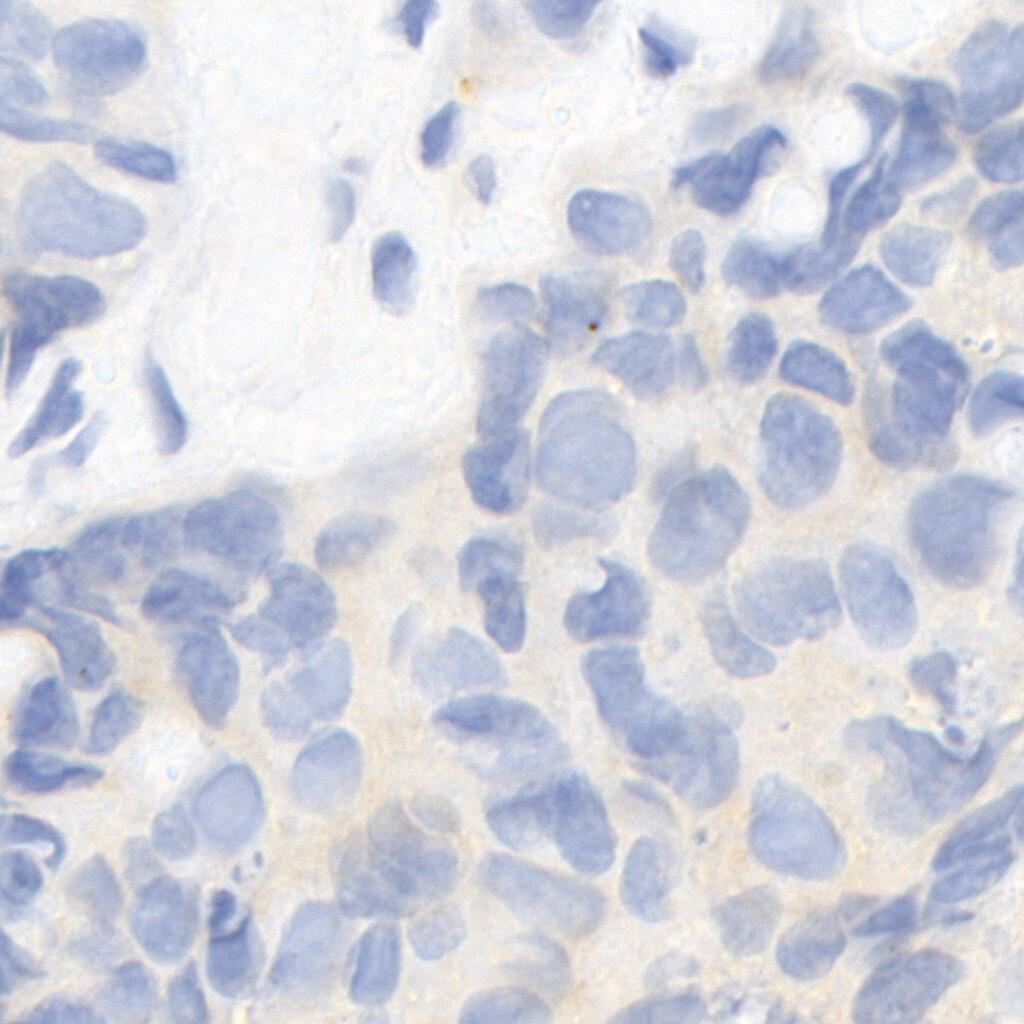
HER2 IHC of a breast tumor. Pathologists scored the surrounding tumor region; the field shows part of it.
Region's HER2 IHC score: 0
Interpretation: negative